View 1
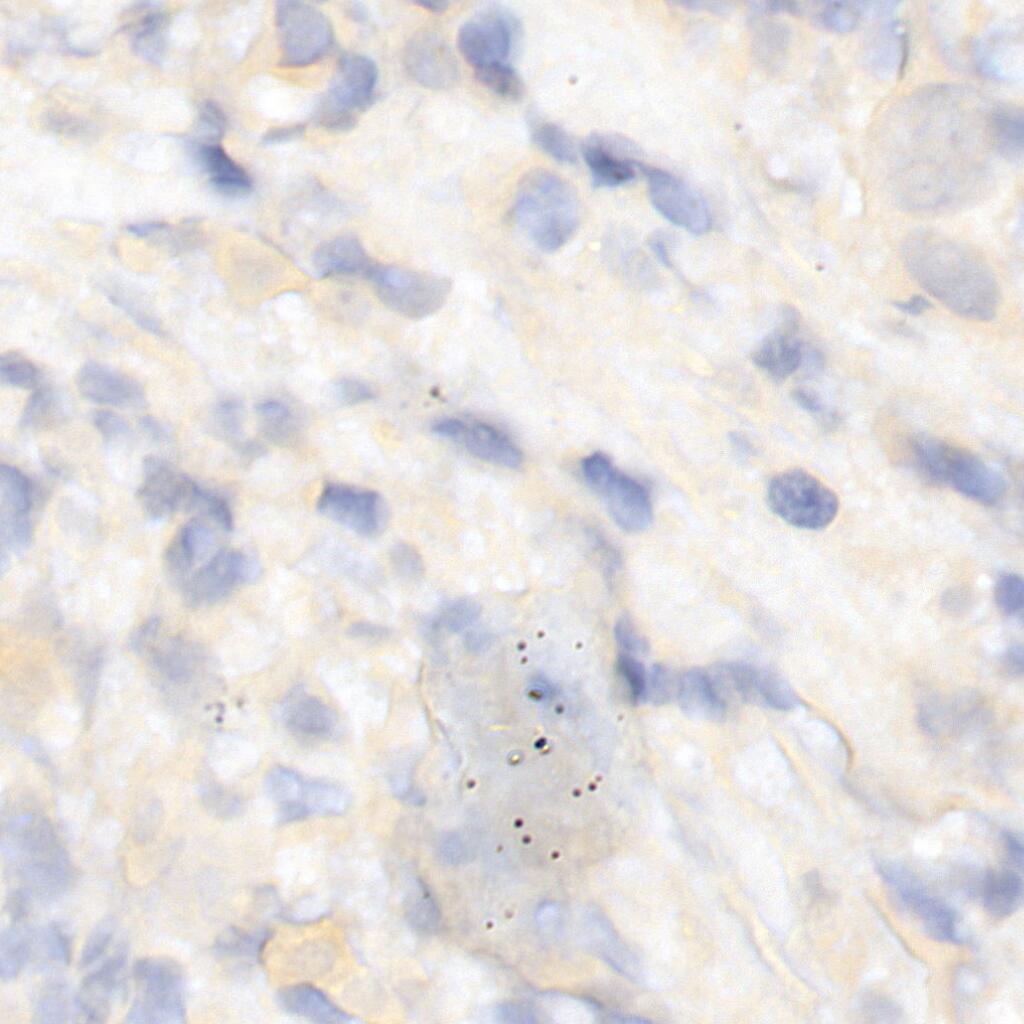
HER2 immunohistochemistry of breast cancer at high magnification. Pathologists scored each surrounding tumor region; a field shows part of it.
Region's HER2 IHC score: 0
Interpretation: negative
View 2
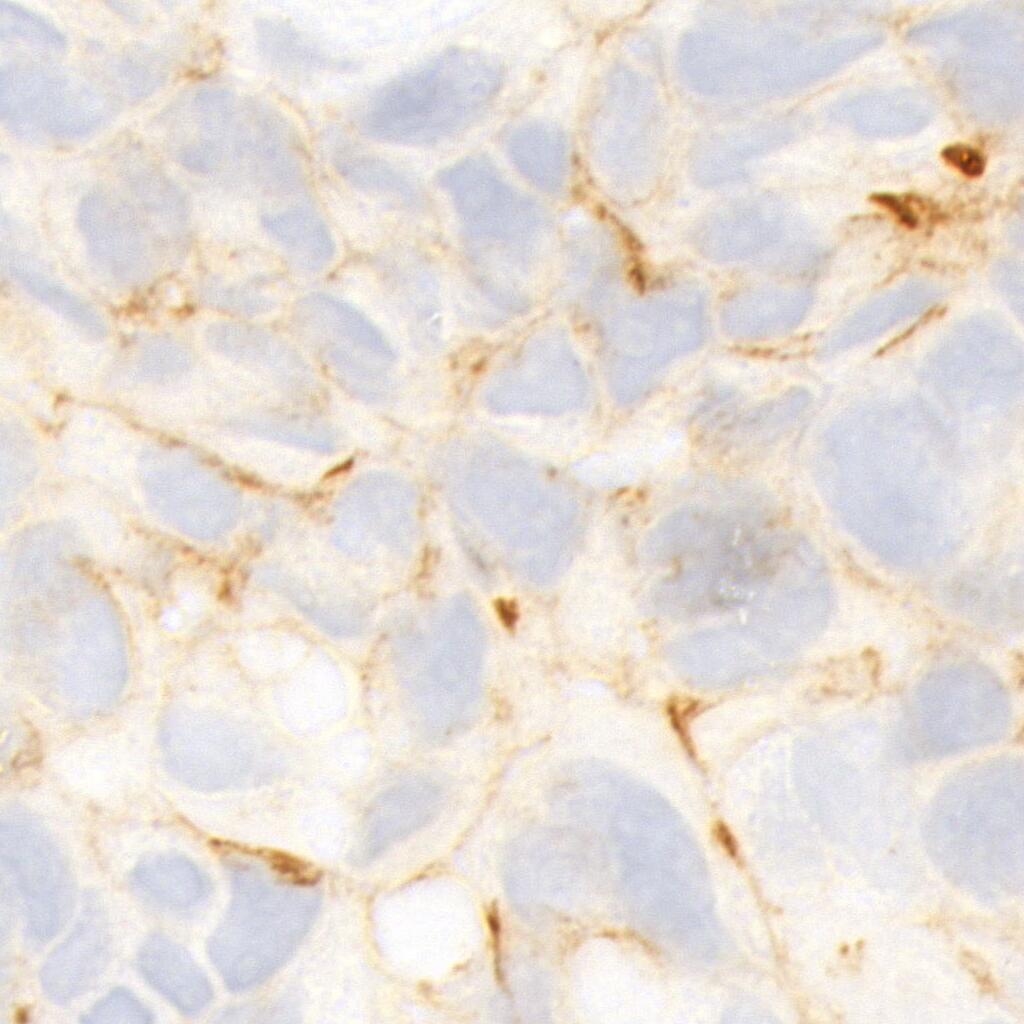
IHC score of the tumor region: 1+
Interpretation: negative
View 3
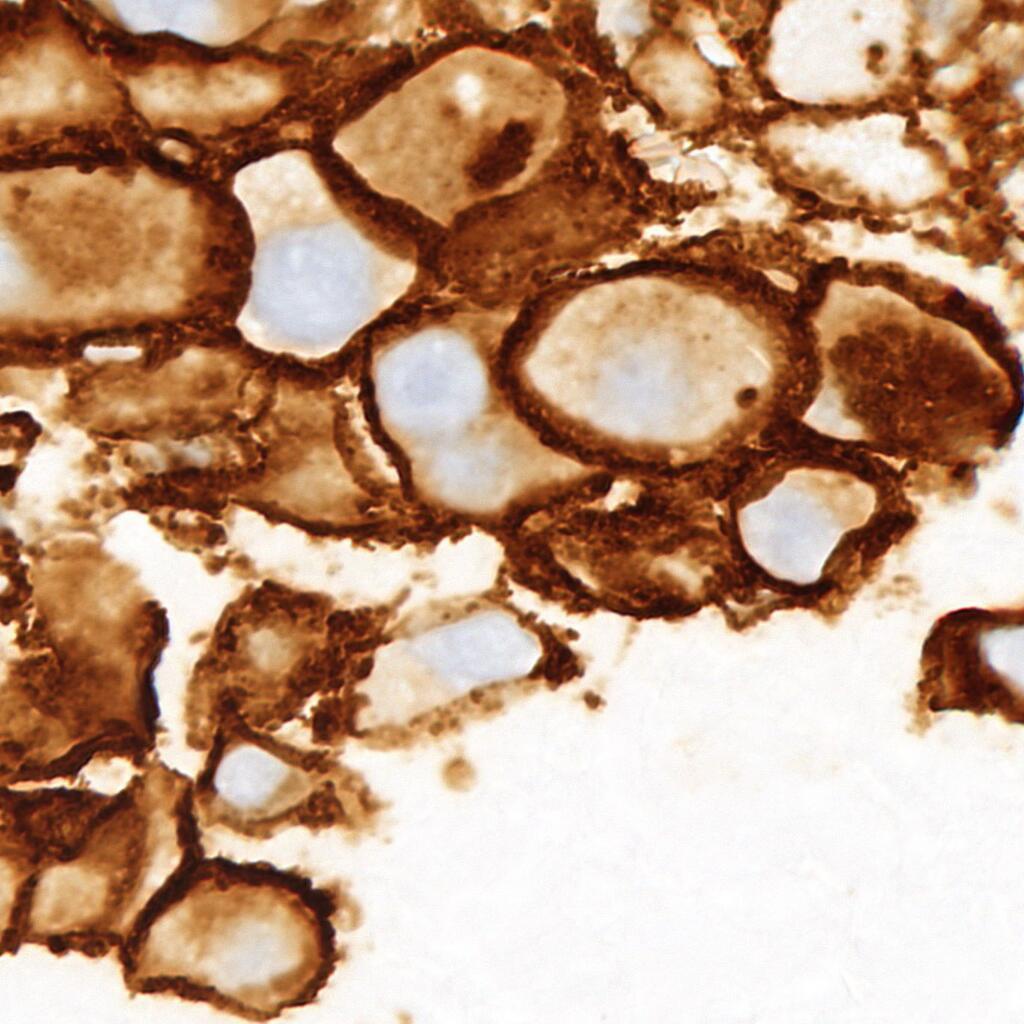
IHC score of the tumor region: 3+
Interpretation: positive
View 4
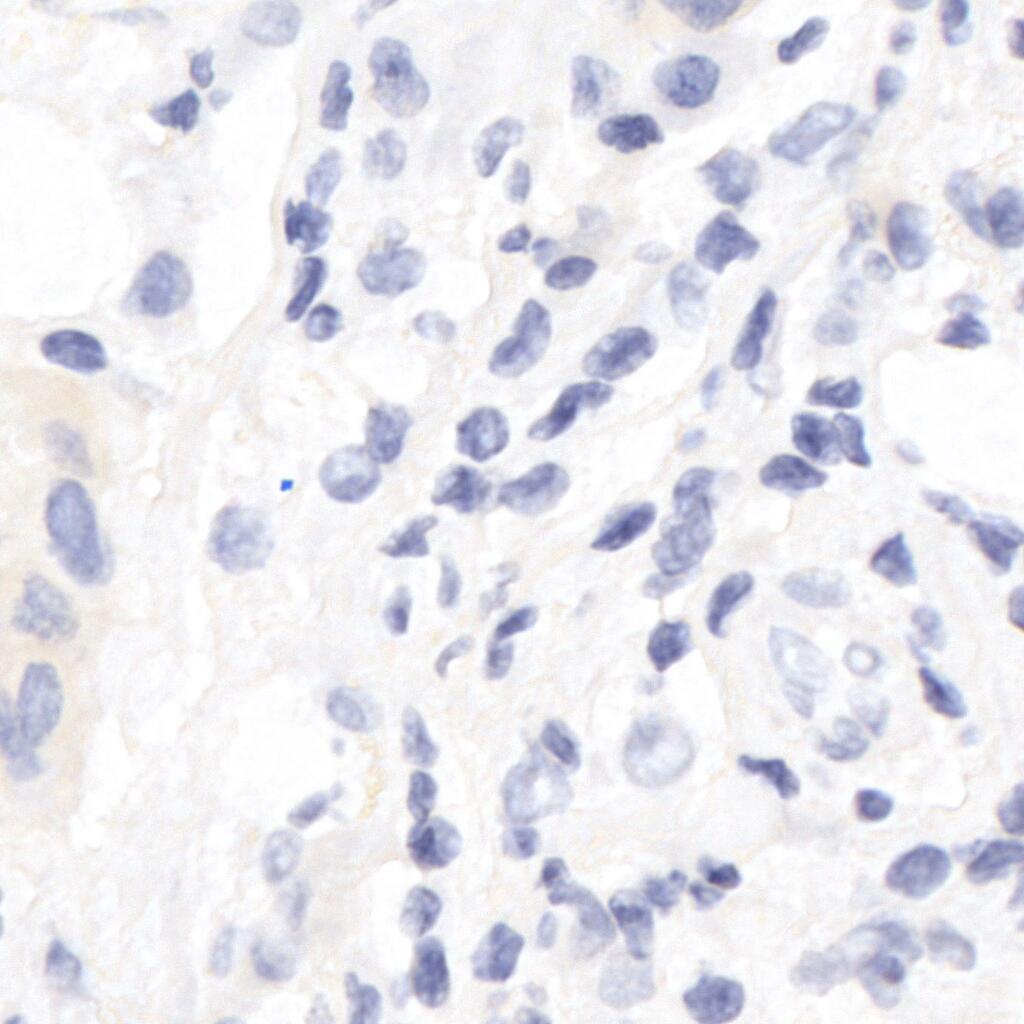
HER2 score of the region: 0
Interpretation: negative